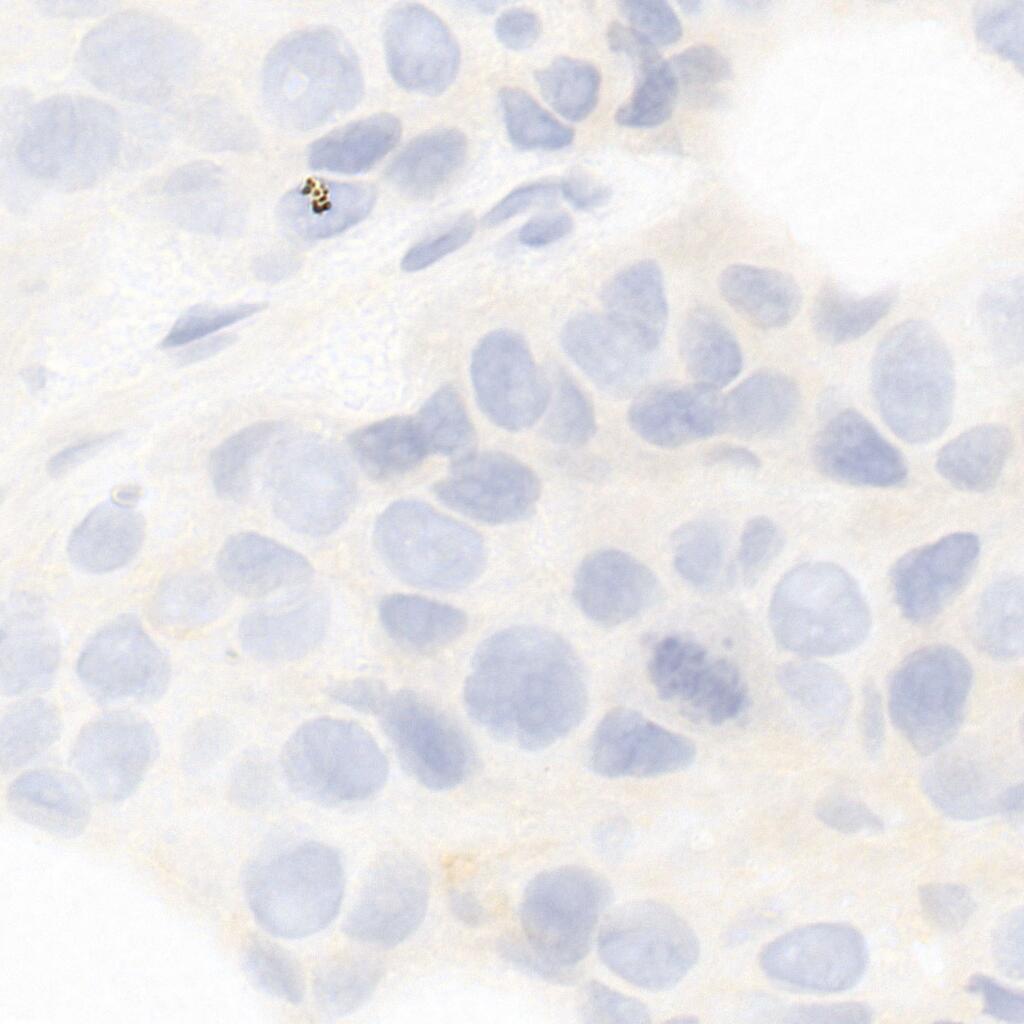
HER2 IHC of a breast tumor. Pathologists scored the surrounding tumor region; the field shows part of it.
HER2 score of the region: 0, negative.